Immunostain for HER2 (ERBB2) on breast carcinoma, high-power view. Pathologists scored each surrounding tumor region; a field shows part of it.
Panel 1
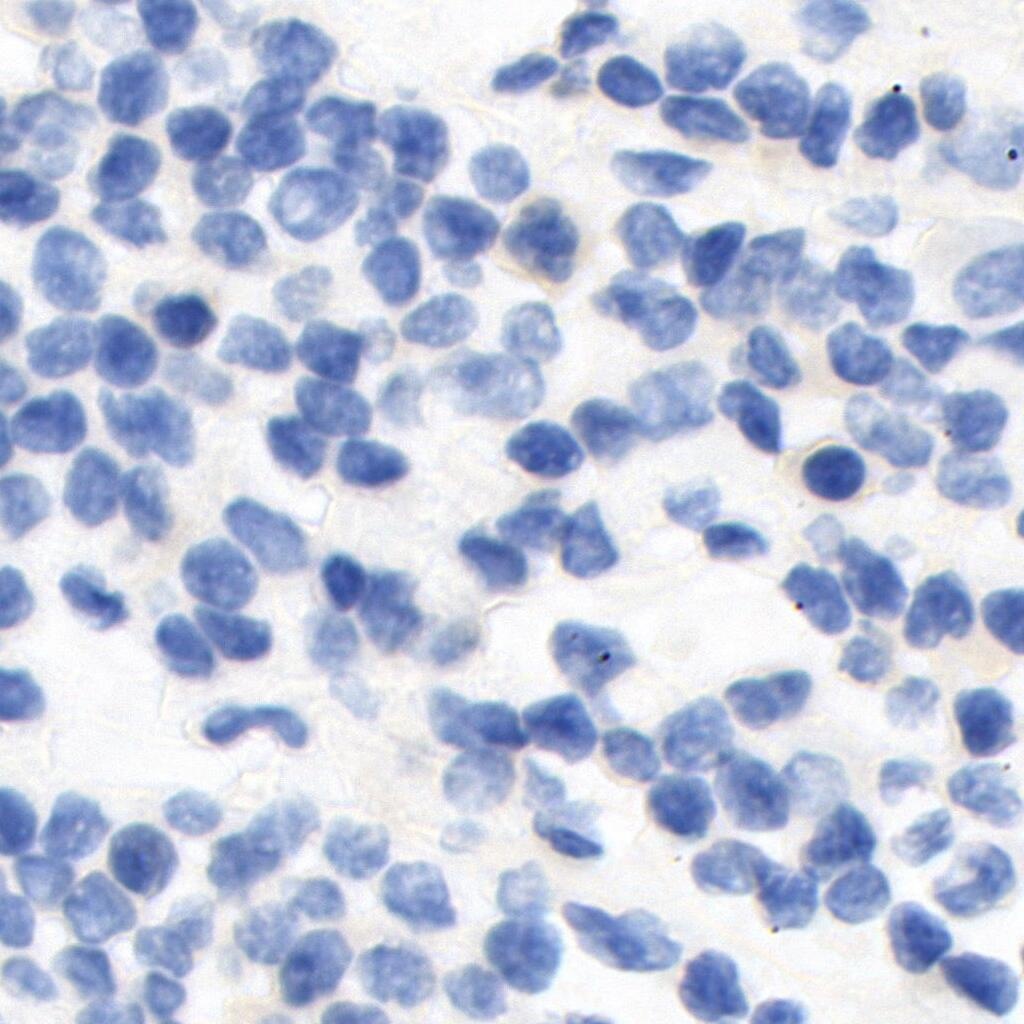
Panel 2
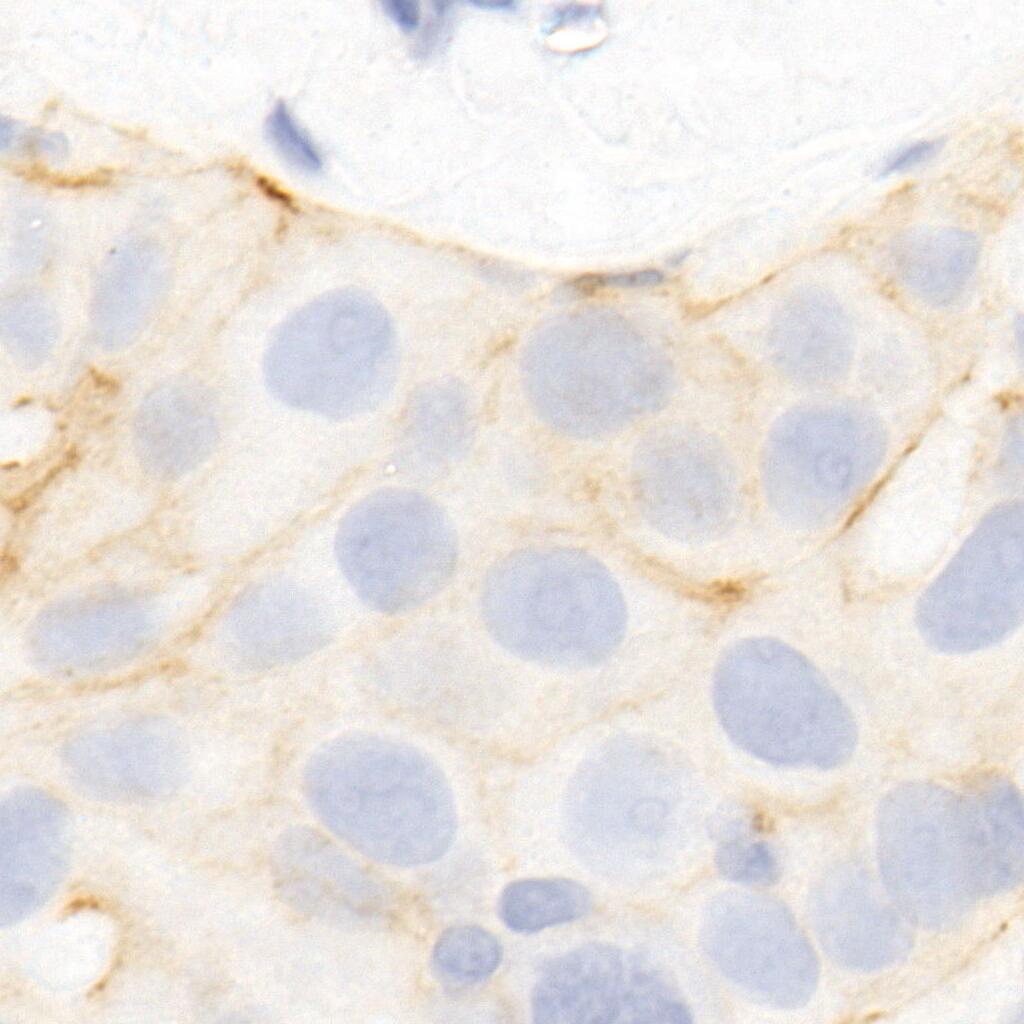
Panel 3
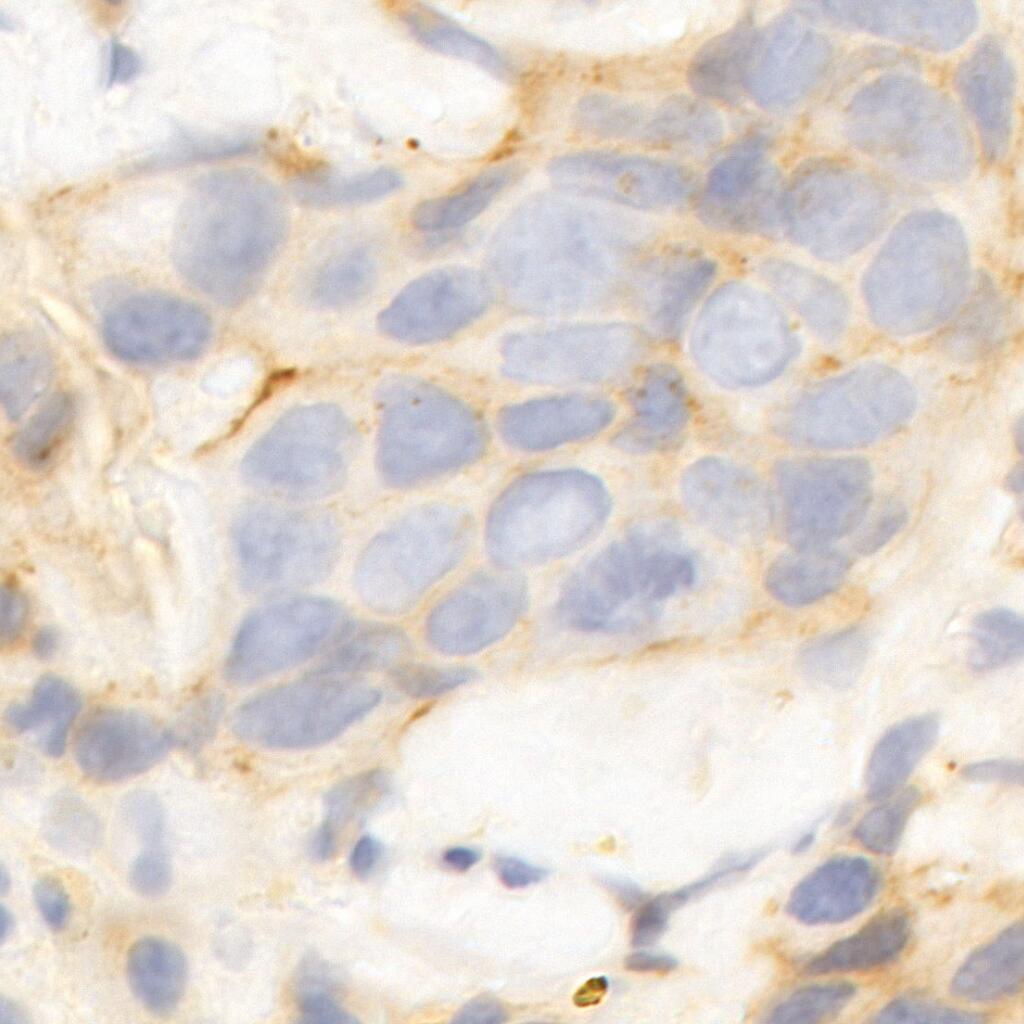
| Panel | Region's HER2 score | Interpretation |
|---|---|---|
| 1 | 0 | negative |
| 2 | 1+ | negative |
| 3 | 1+ | negative |